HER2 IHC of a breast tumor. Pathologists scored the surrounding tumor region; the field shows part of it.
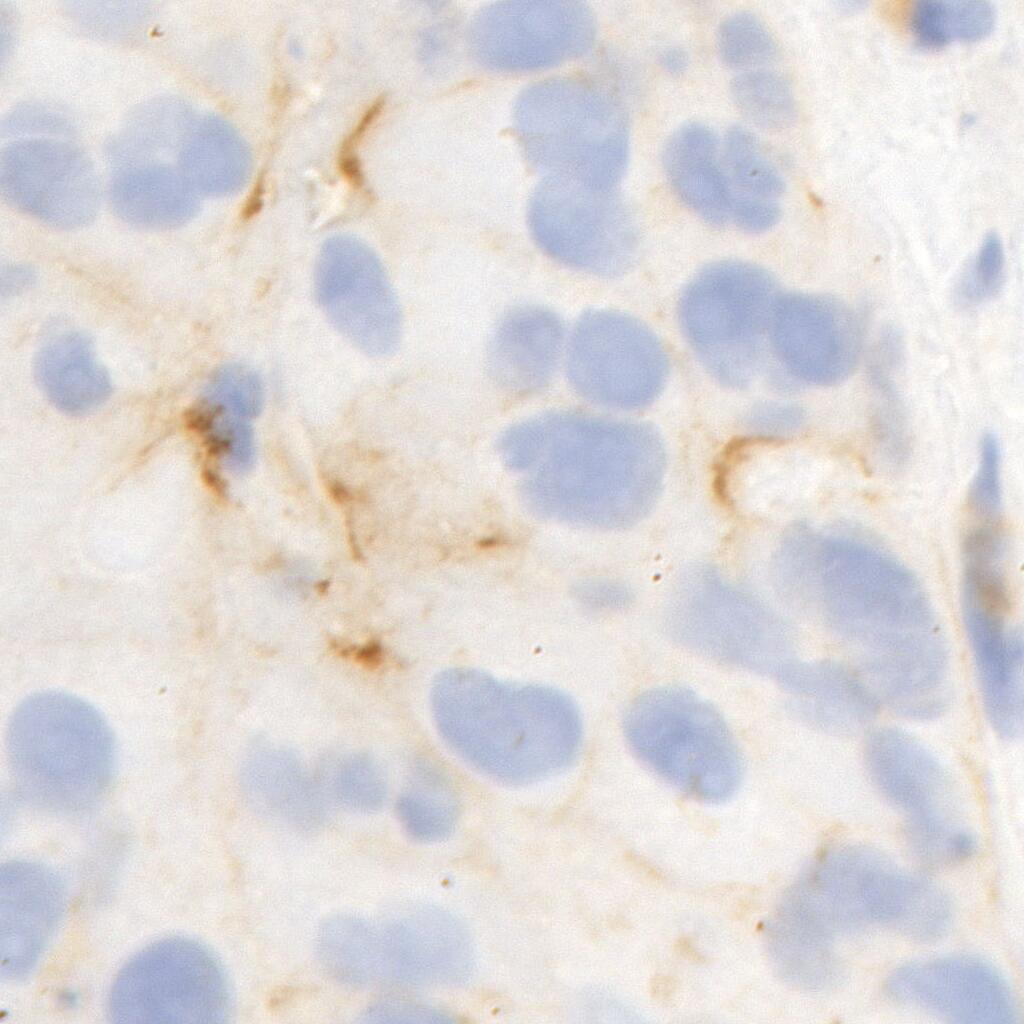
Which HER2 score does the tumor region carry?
The region scores 1+, which is negative. A patient's HER2 score is read over the whole tumor, not one field.